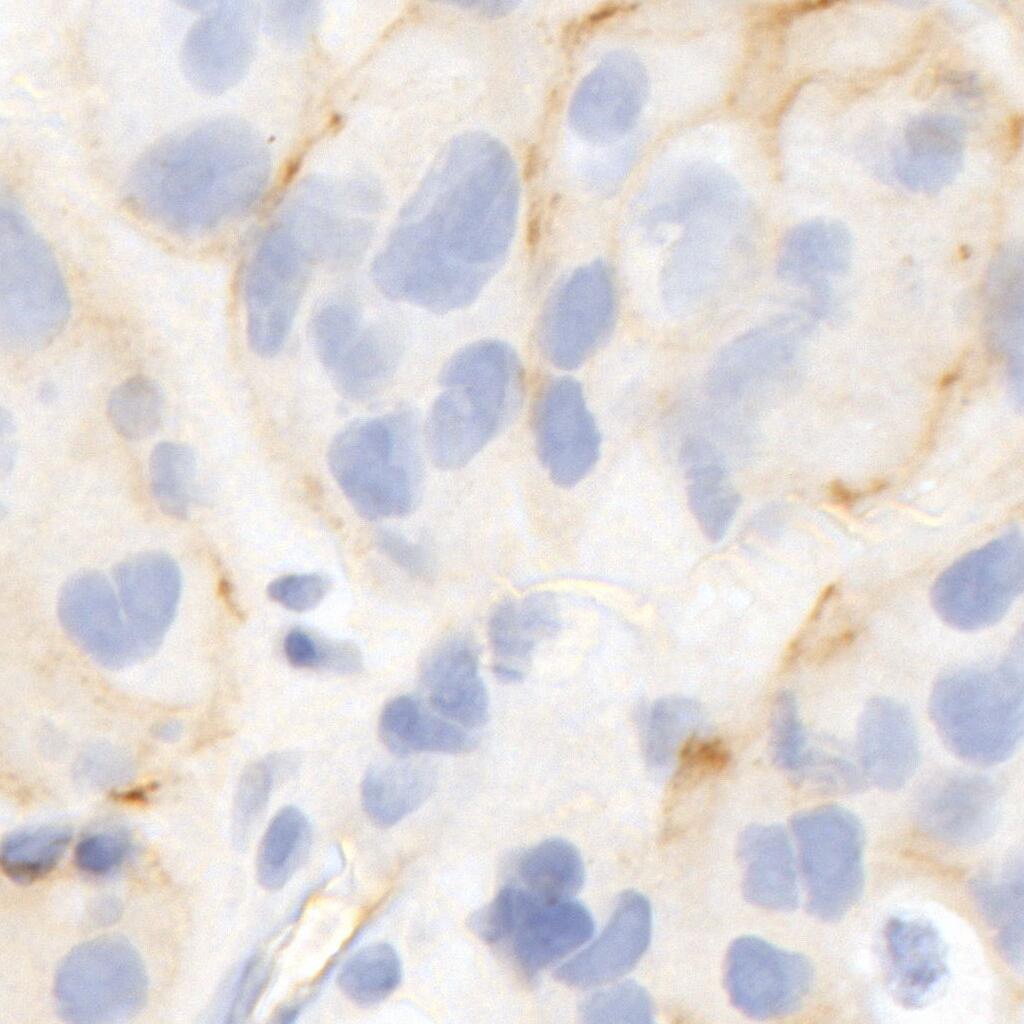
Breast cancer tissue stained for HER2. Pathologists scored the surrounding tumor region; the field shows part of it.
Region's HER2 IHC score: 1+
Interpretation: negative